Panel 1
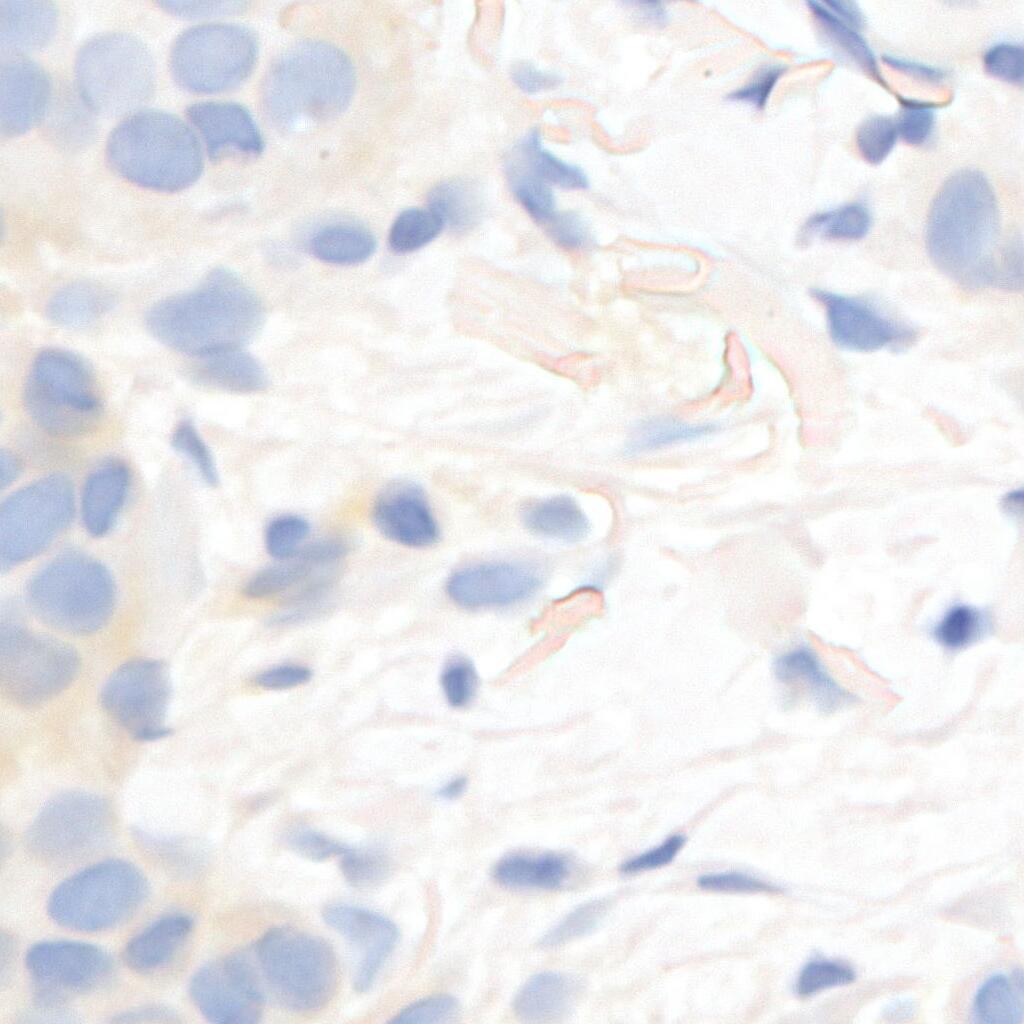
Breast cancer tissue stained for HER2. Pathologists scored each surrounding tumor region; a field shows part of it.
The region is negative for HER2 by immunohistochemistry (score 0).
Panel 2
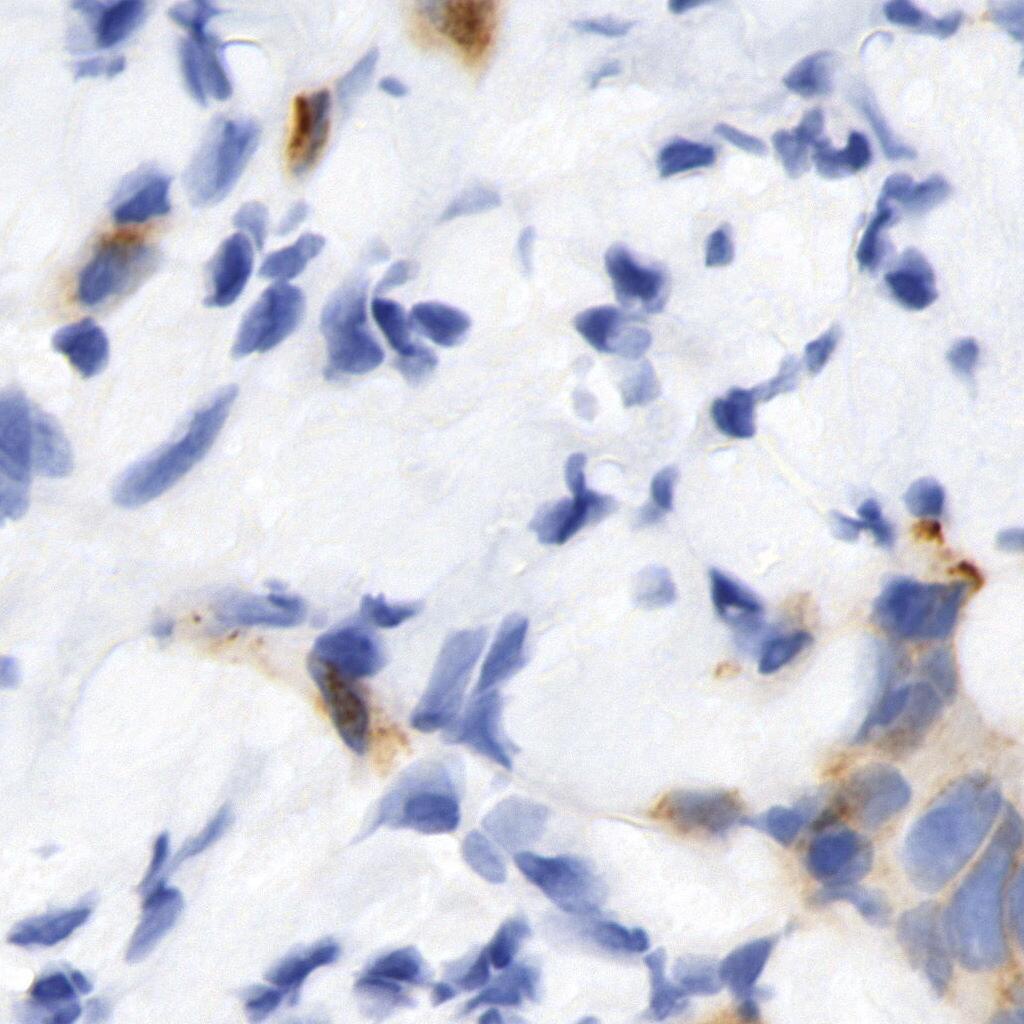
The region scores 1+, which is negative.